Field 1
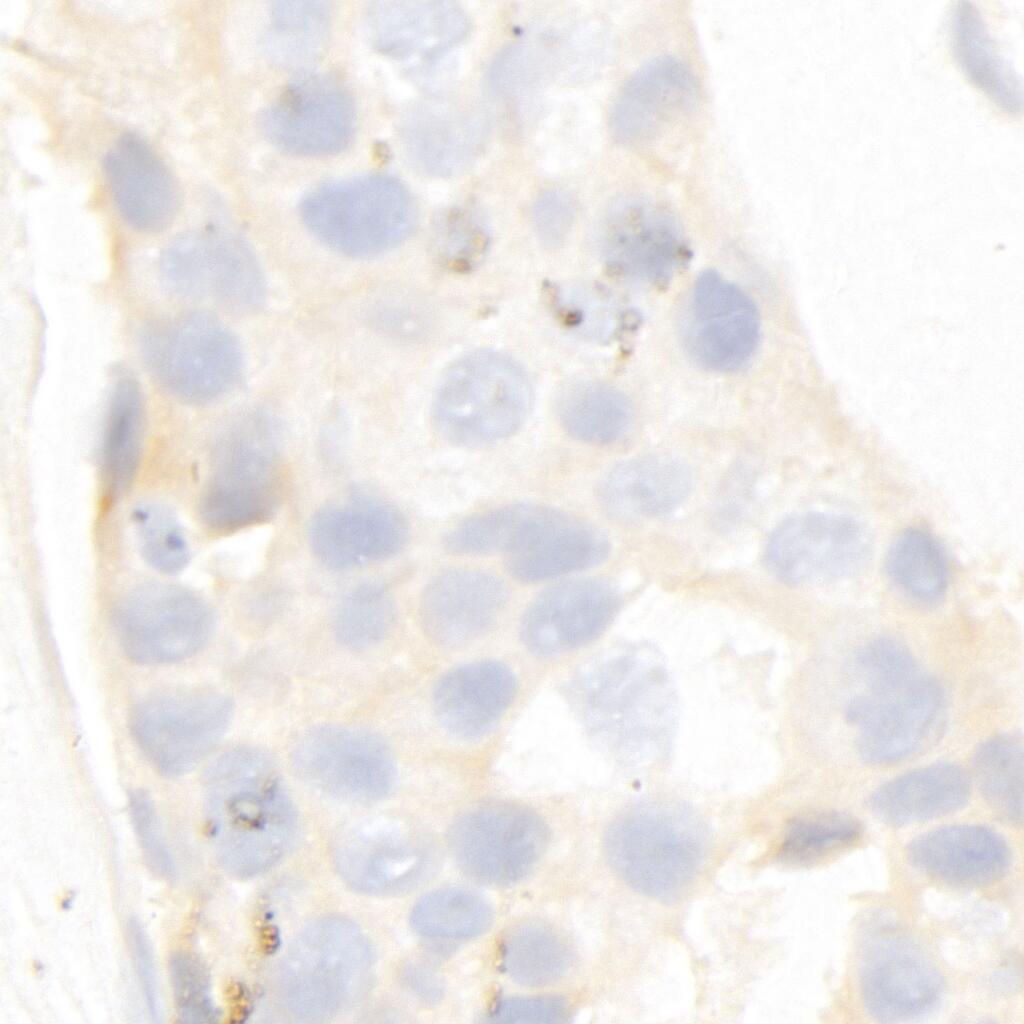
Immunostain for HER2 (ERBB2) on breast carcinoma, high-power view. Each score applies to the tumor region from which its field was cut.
IHC score of the tumor region: 0 (negative). A patient's HER2 score is read over the whole tumor, not one field.
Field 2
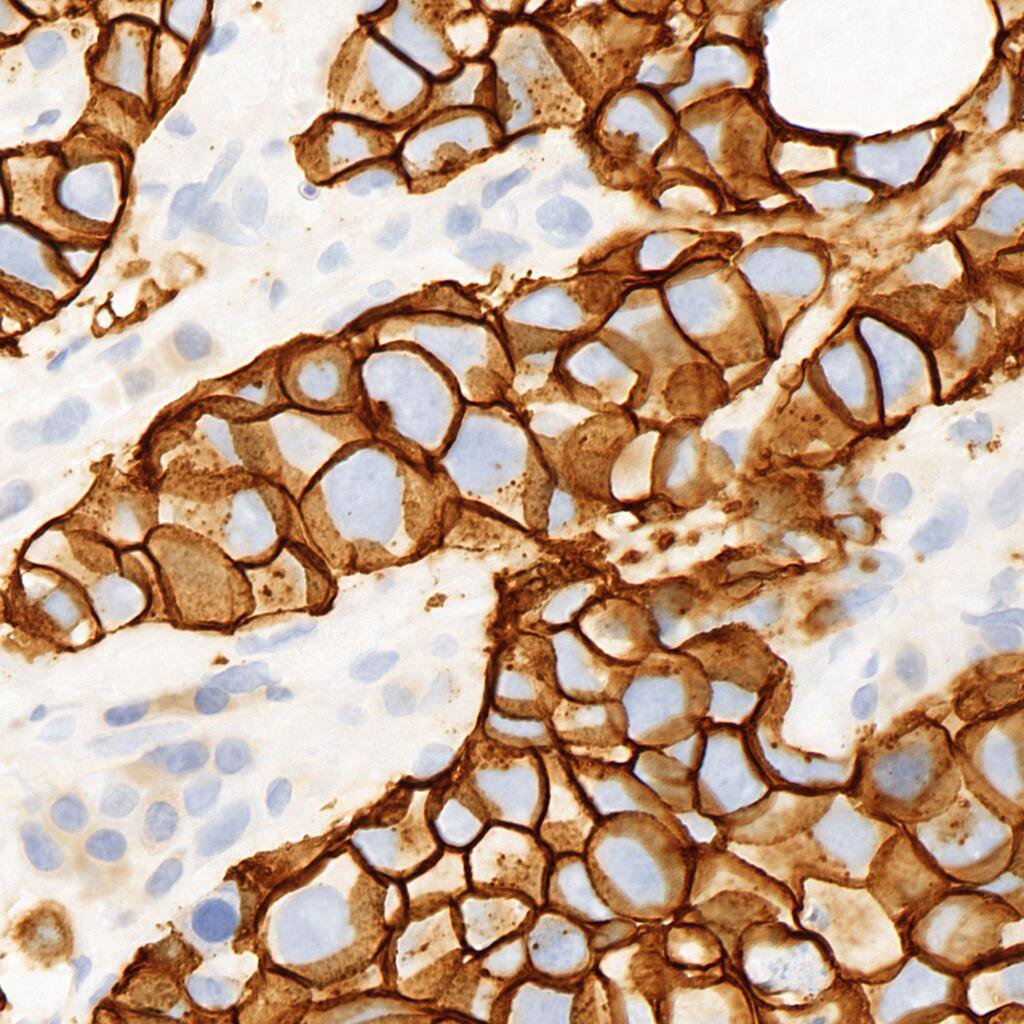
IHC score of the tumor region: 3+, positive. This score means intense, complete circumferential membrane staining in over 10% of tumor cells.